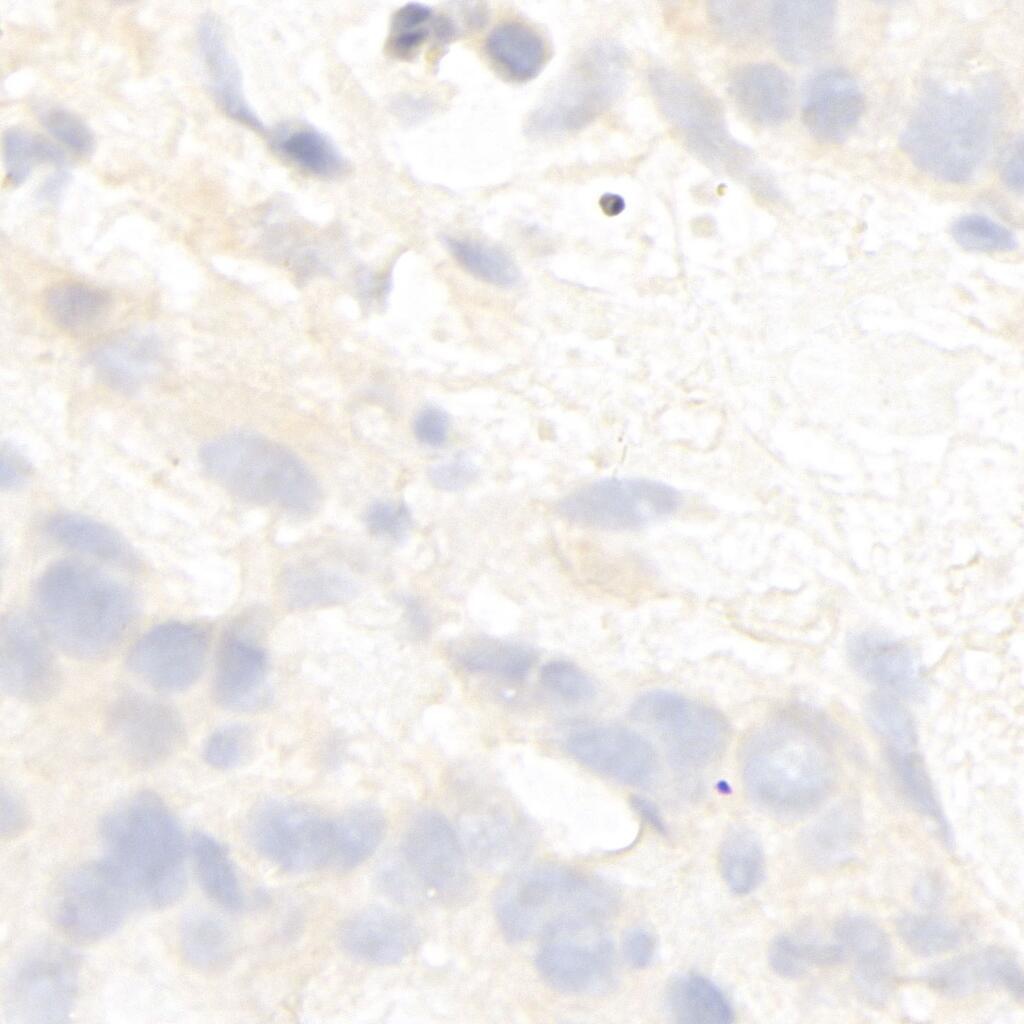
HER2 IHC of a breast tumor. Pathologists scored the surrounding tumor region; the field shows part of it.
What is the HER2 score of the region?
Region's HER2 IHC score: 0, negative.